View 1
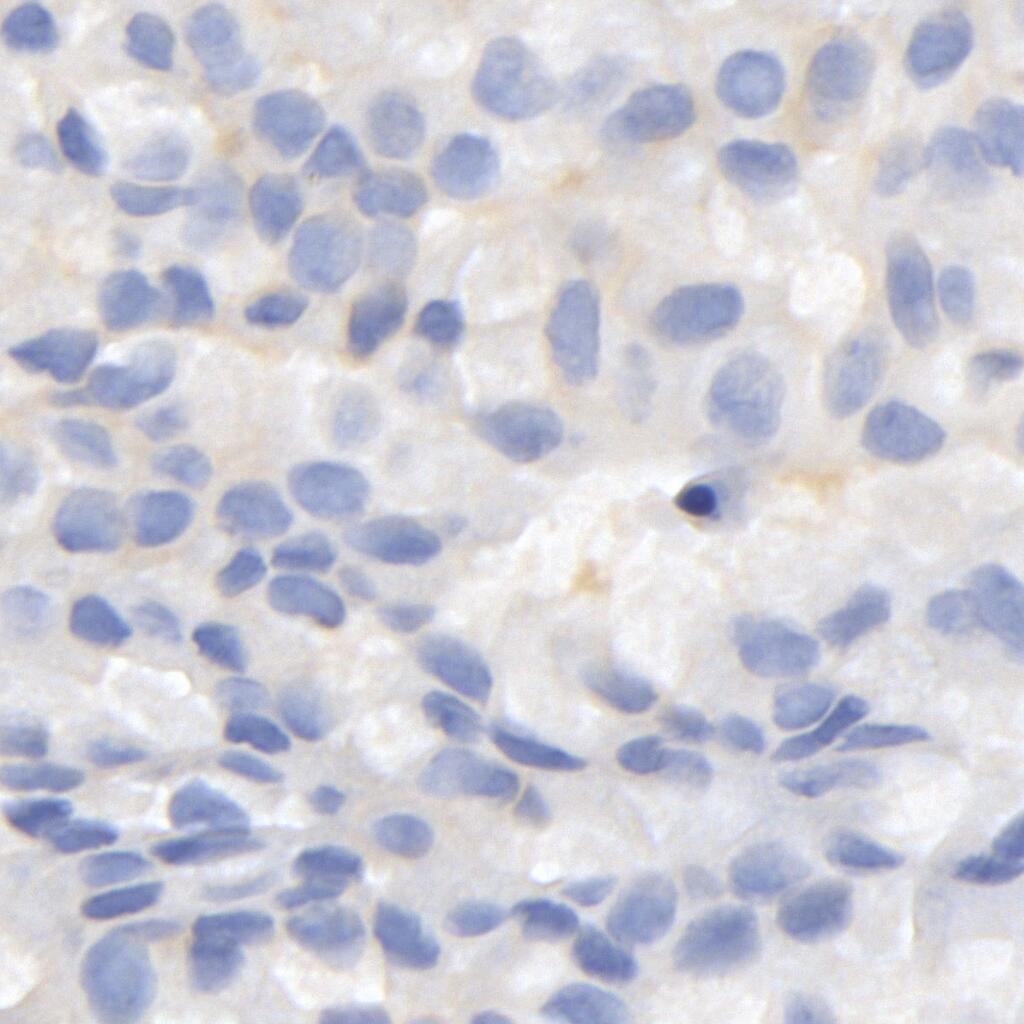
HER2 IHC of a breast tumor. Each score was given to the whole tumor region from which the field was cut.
{"region_her2_ihc_score": "0", "interpretation": "negative"}
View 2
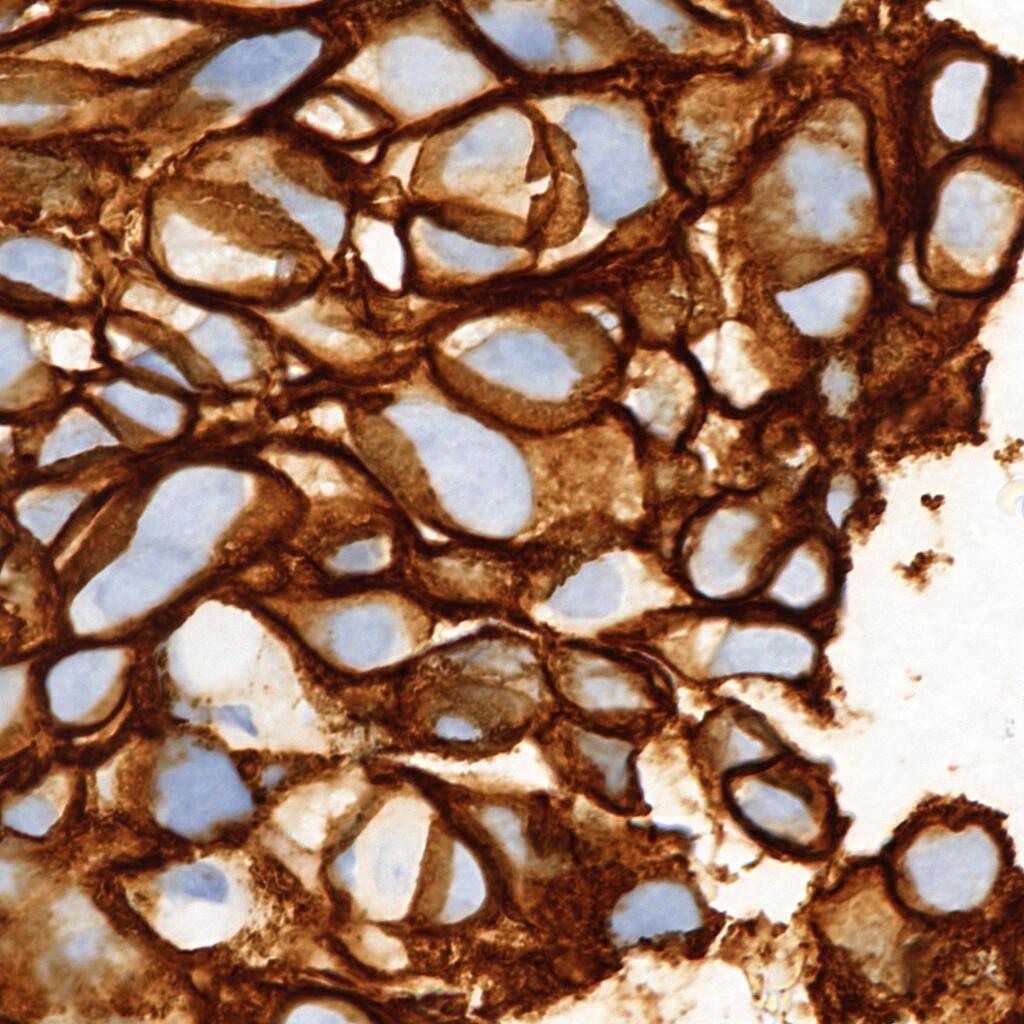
{"region_her2_ihc_score": "3+", "interpretation": "positive"}
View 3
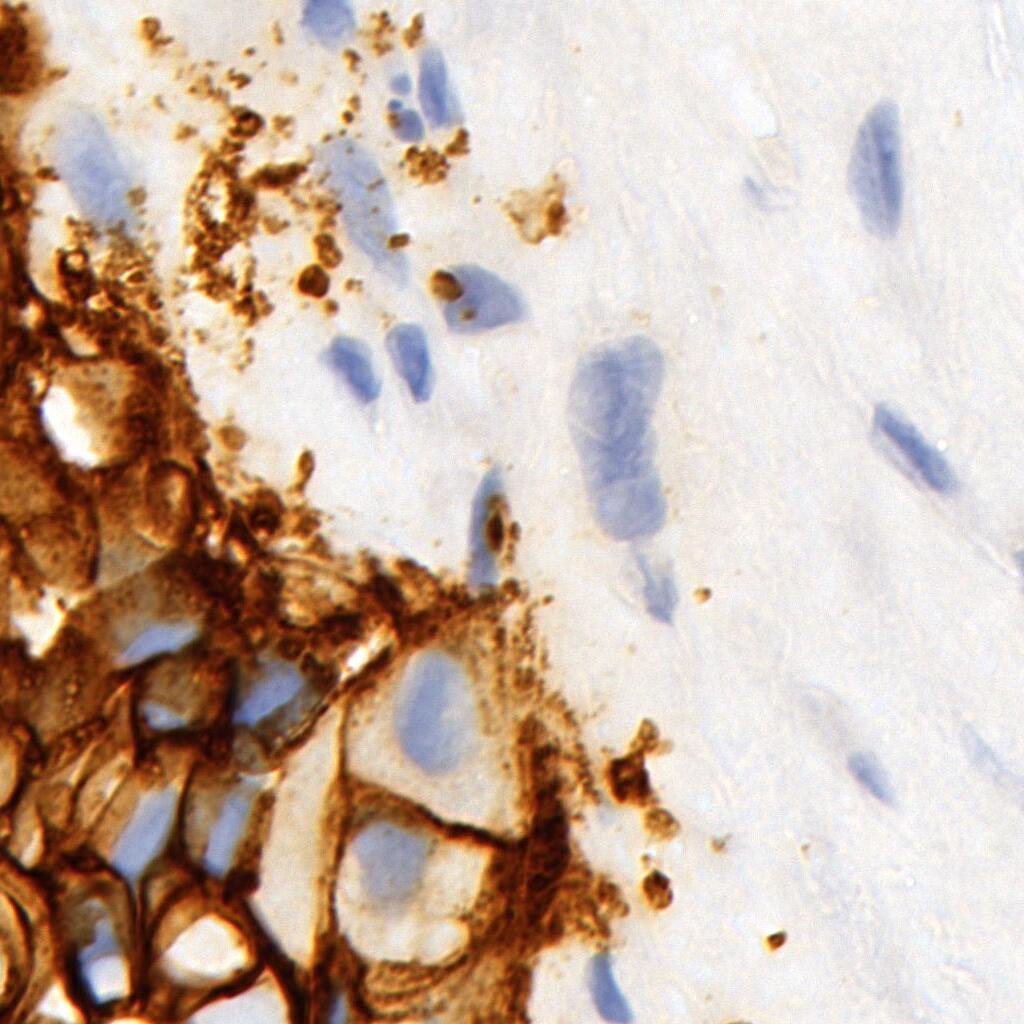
{"region_her2_score": "3+", "interpretation": "positive"}